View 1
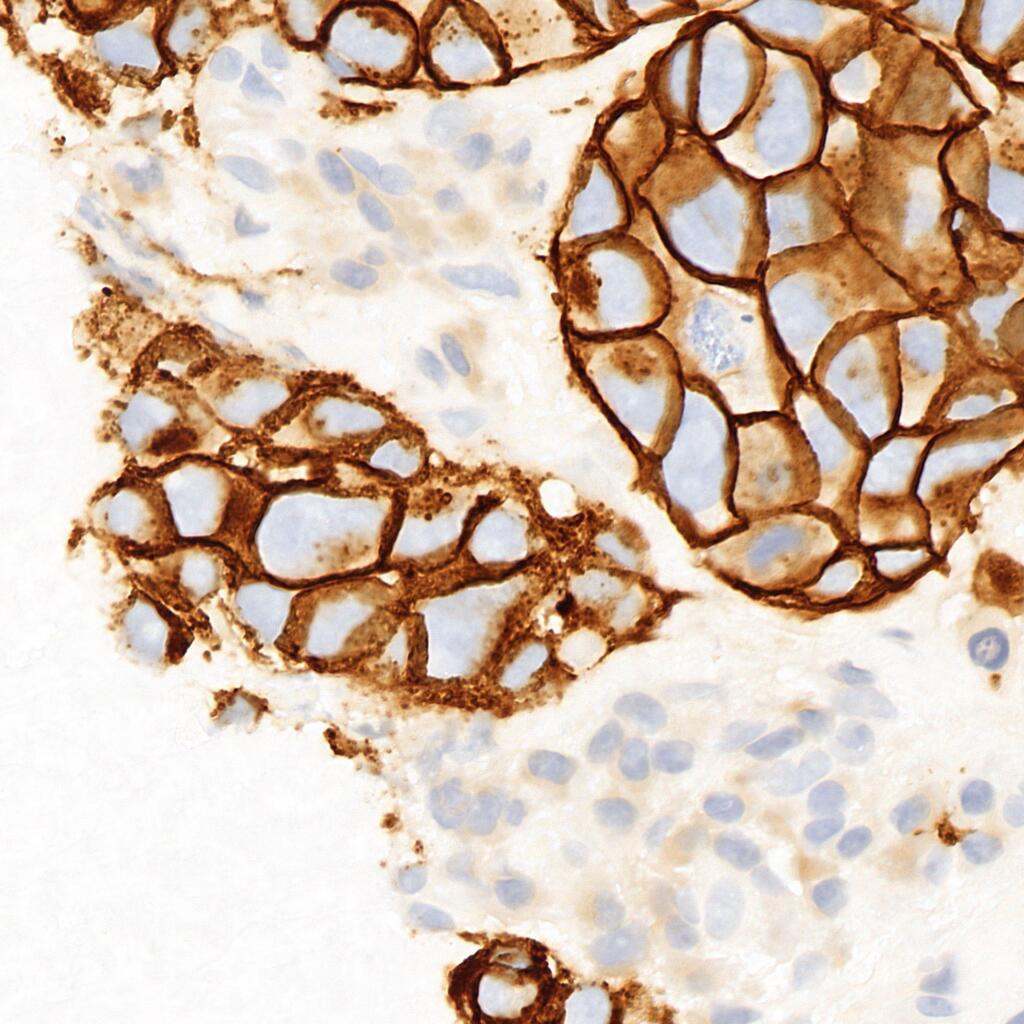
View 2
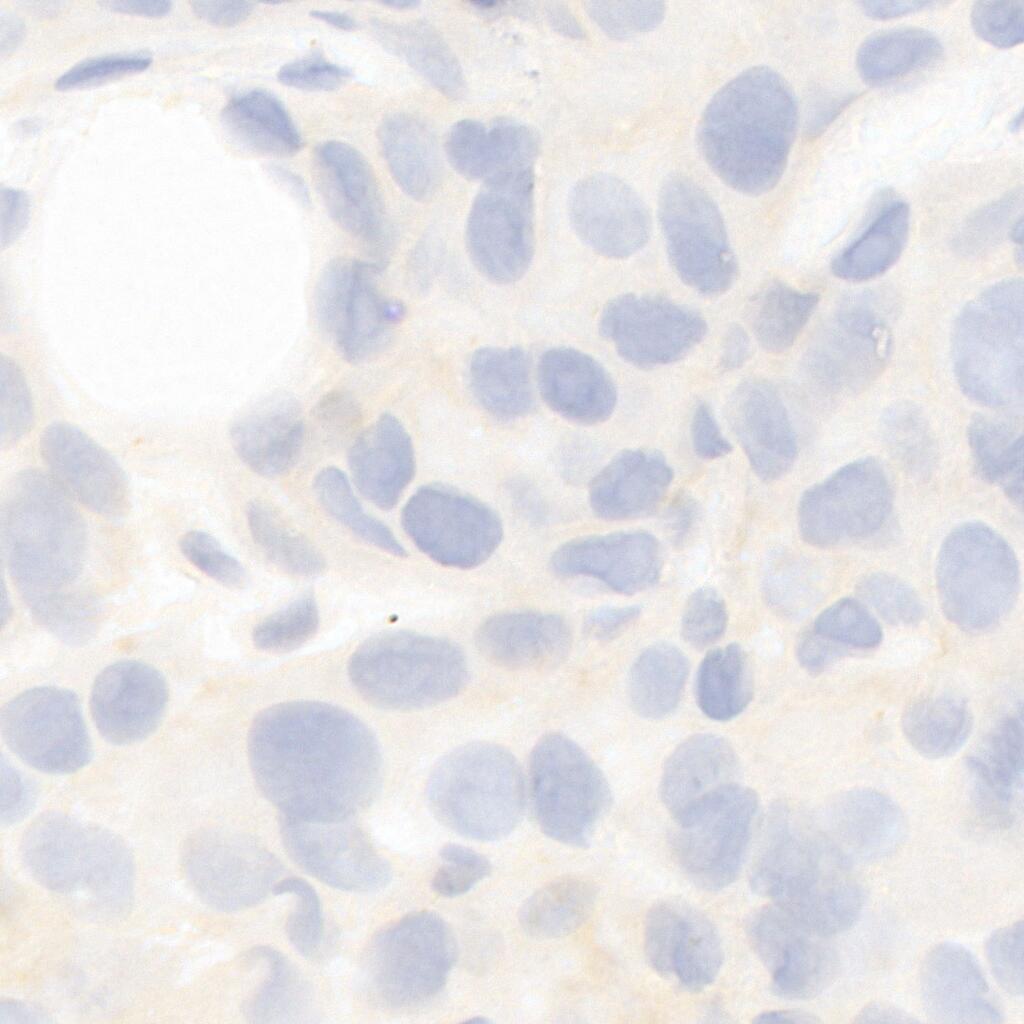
Breast carcinoma, HER2 immunostain.
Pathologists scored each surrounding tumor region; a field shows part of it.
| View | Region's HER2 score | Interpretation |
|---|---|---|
| 1 | 3+ | positive |
| 2 | 0 | negative |